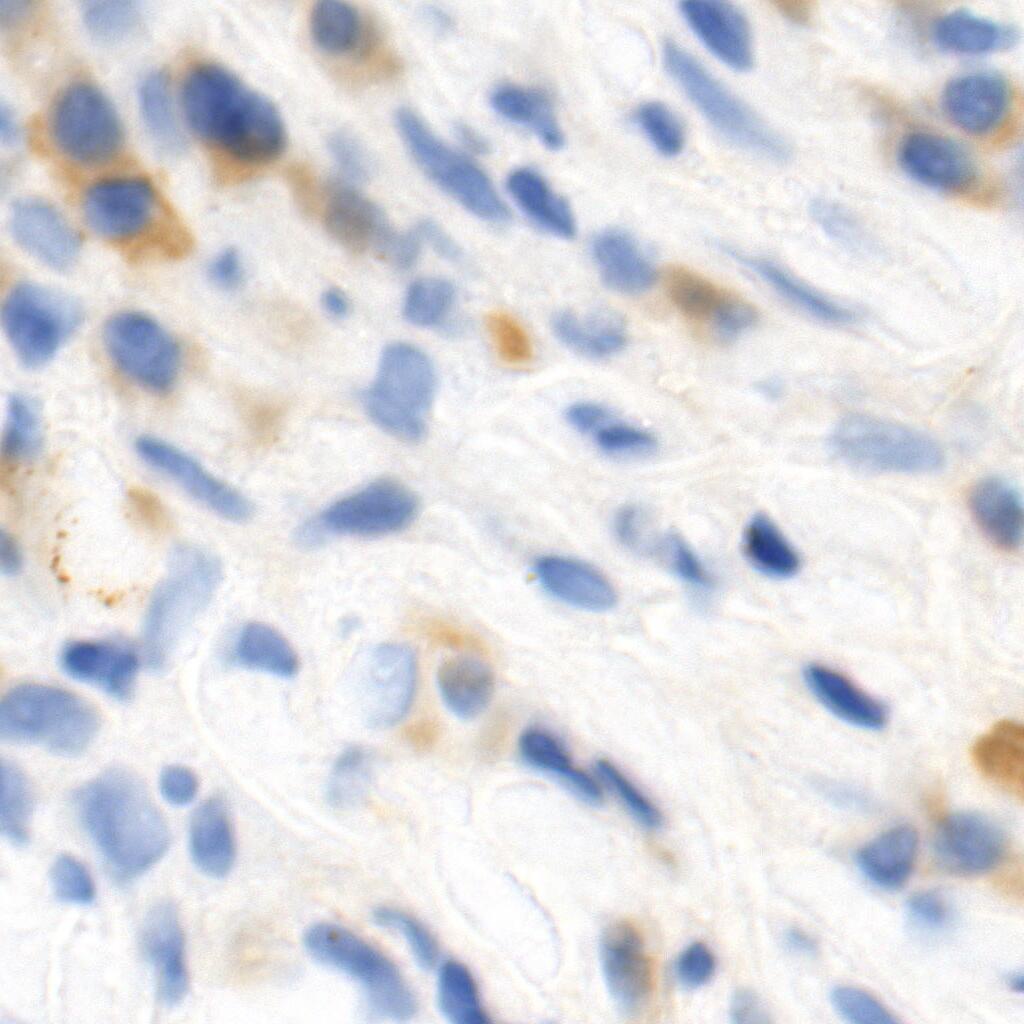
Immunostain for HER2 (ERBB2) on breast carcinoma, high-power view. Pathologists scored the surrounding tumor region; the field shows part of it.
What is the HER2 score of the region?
The region scores 0, which is negative. A patient's HER2 score is read over the whole tumor, not one field.